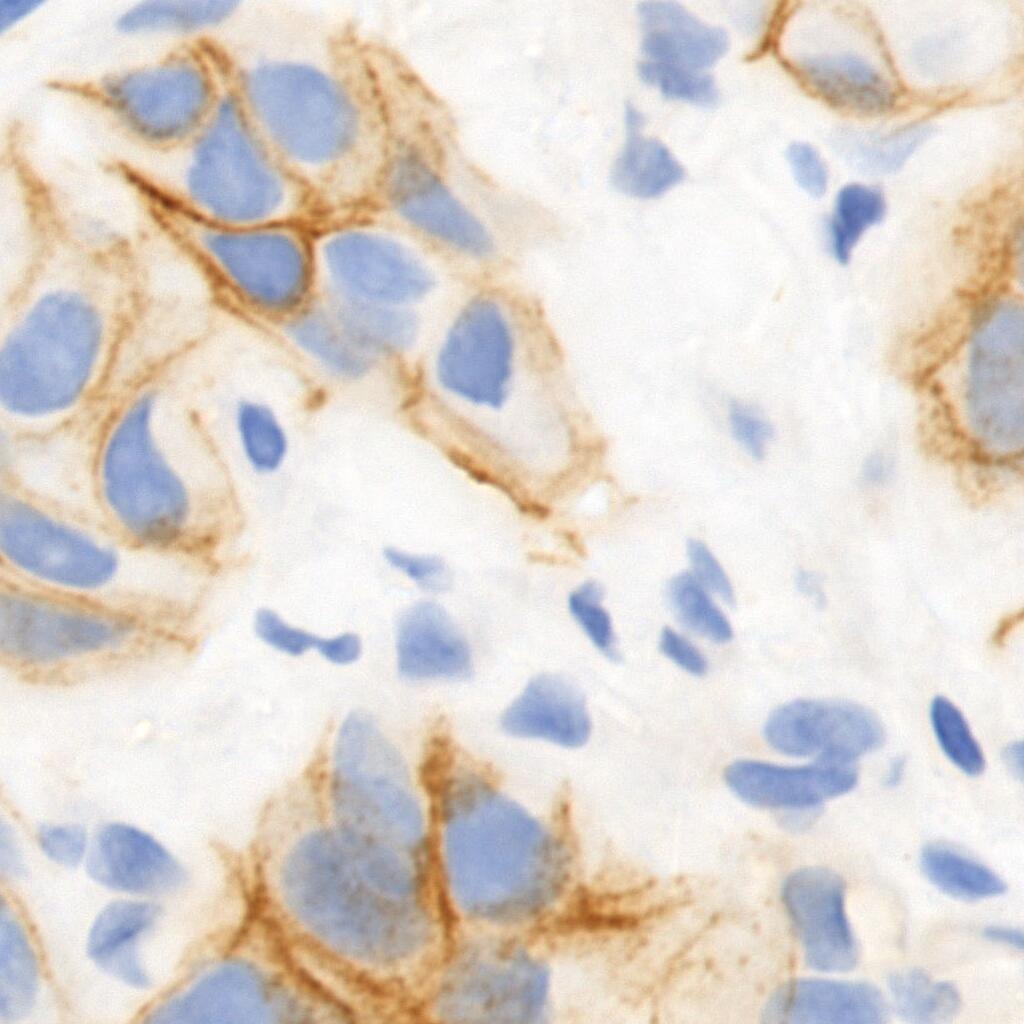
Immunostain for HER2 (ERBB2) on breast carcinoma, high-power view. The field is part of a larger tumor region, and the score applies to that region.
The region is equivocal for HER2 by immunohistochemistry (score 2+).